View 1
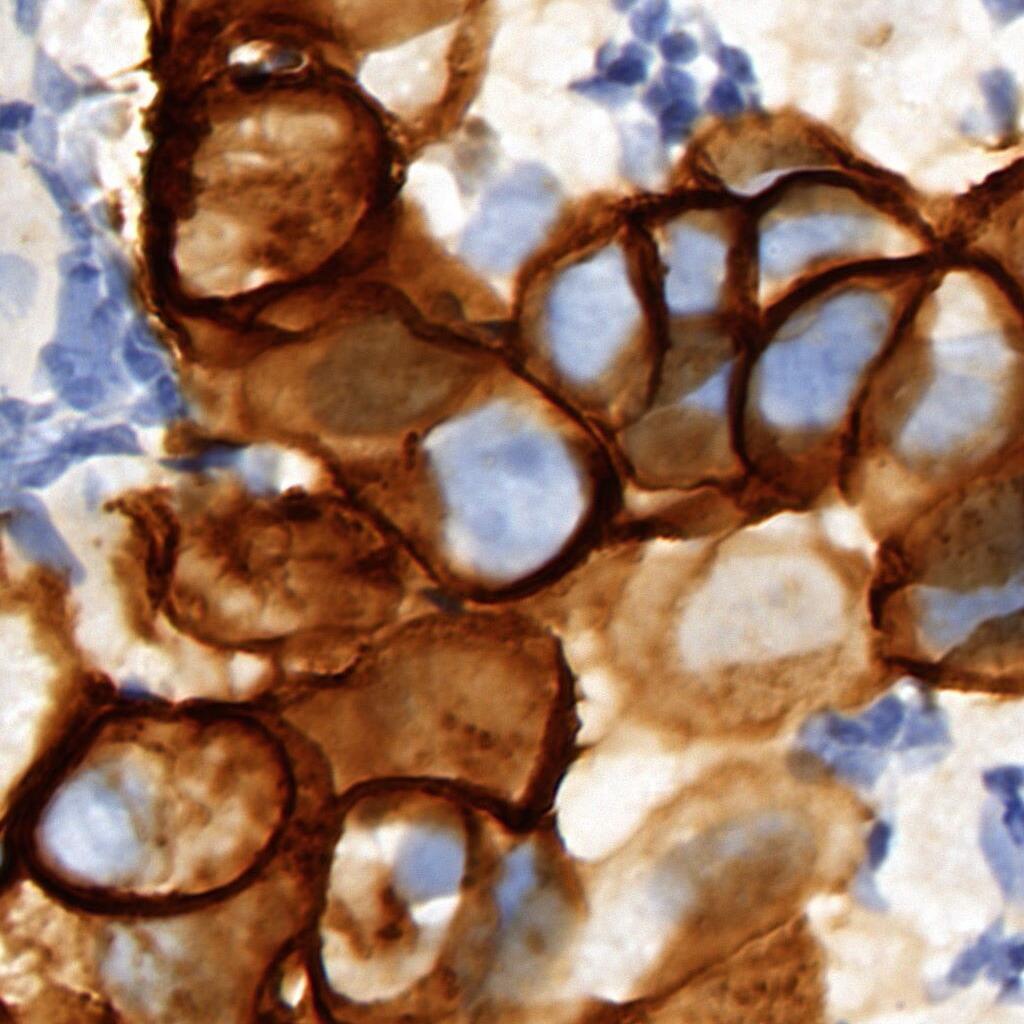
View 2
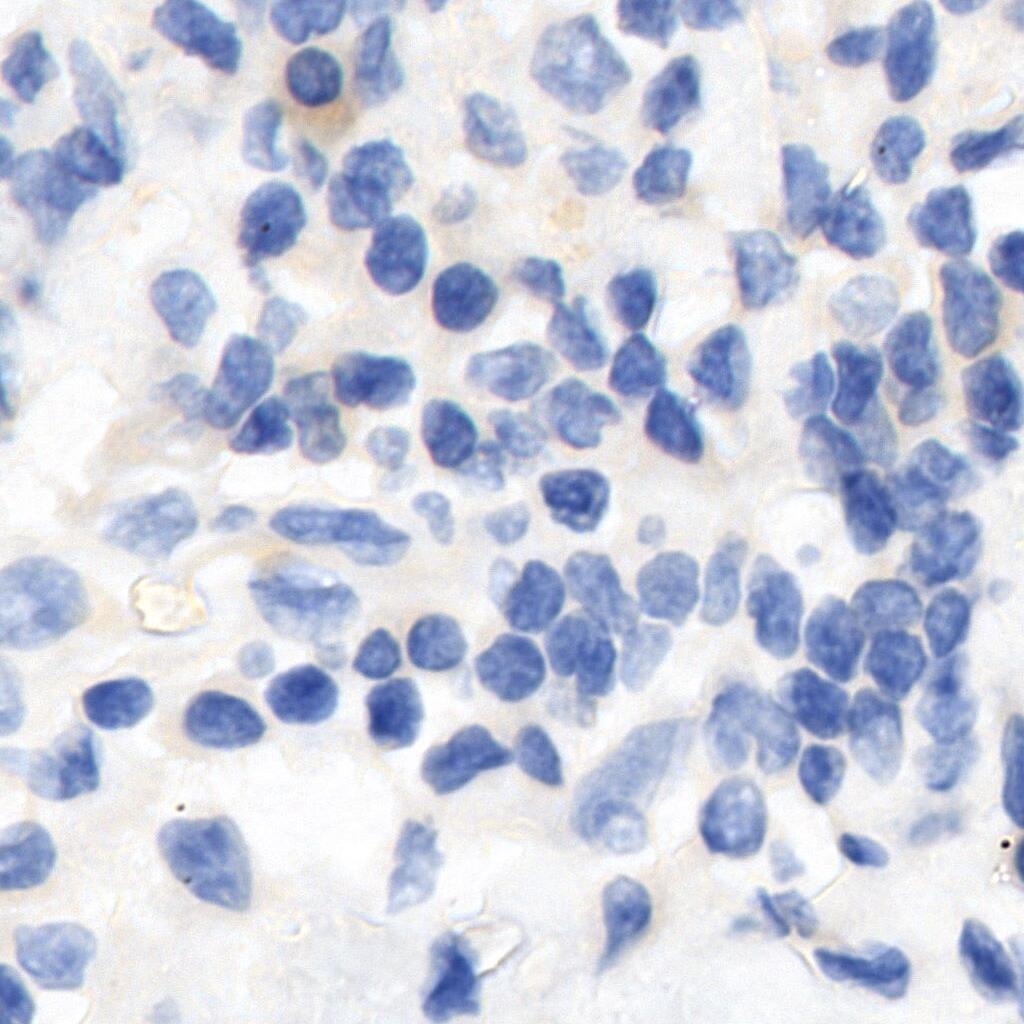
HER2 immunohistochemistry of breast cancer at high magnification.
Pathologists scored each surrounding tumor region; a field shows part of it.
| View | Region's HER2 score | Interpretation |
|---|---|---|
| 1 | 3+ | positive |
| 2 | 0 | negative |